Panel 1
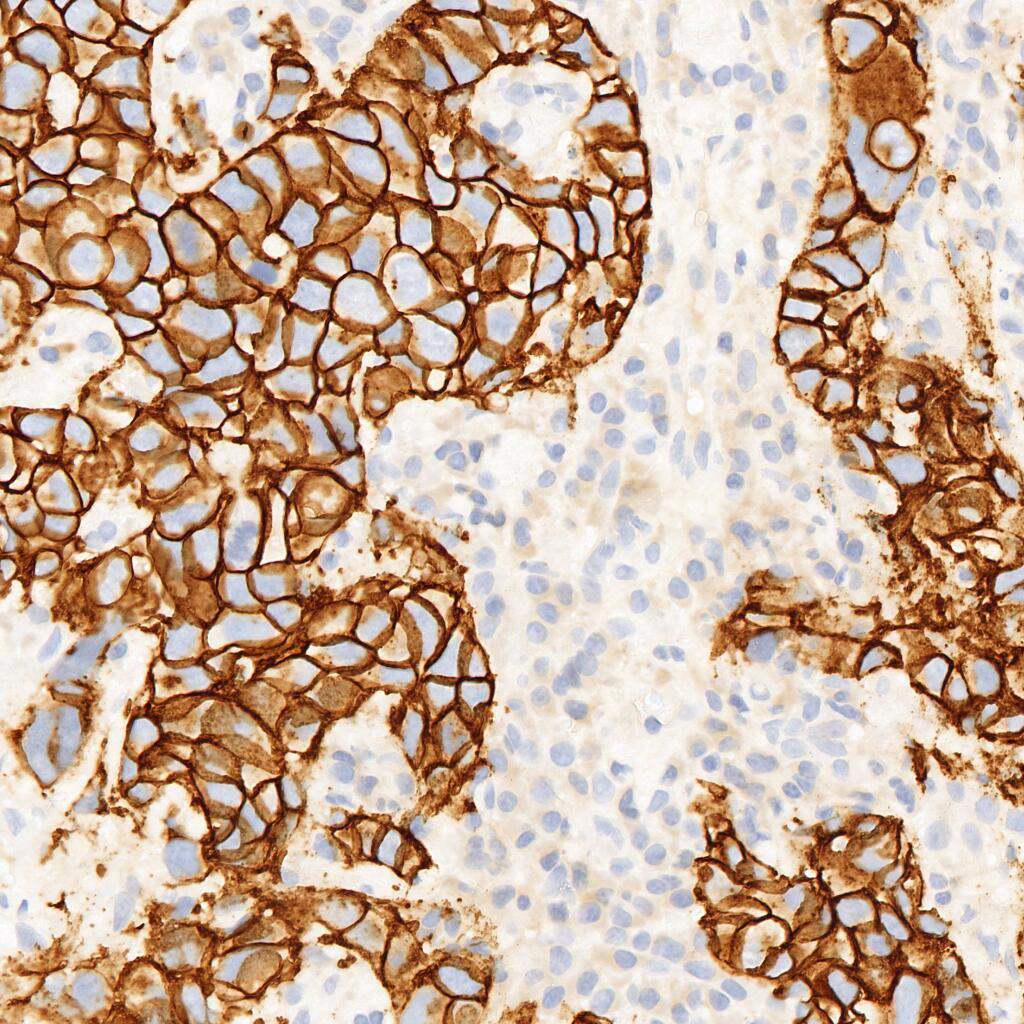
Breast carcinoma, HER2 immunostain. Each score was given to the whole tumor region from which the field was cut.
The region is positive for HER2 by immunohistochemistry (score 3+).
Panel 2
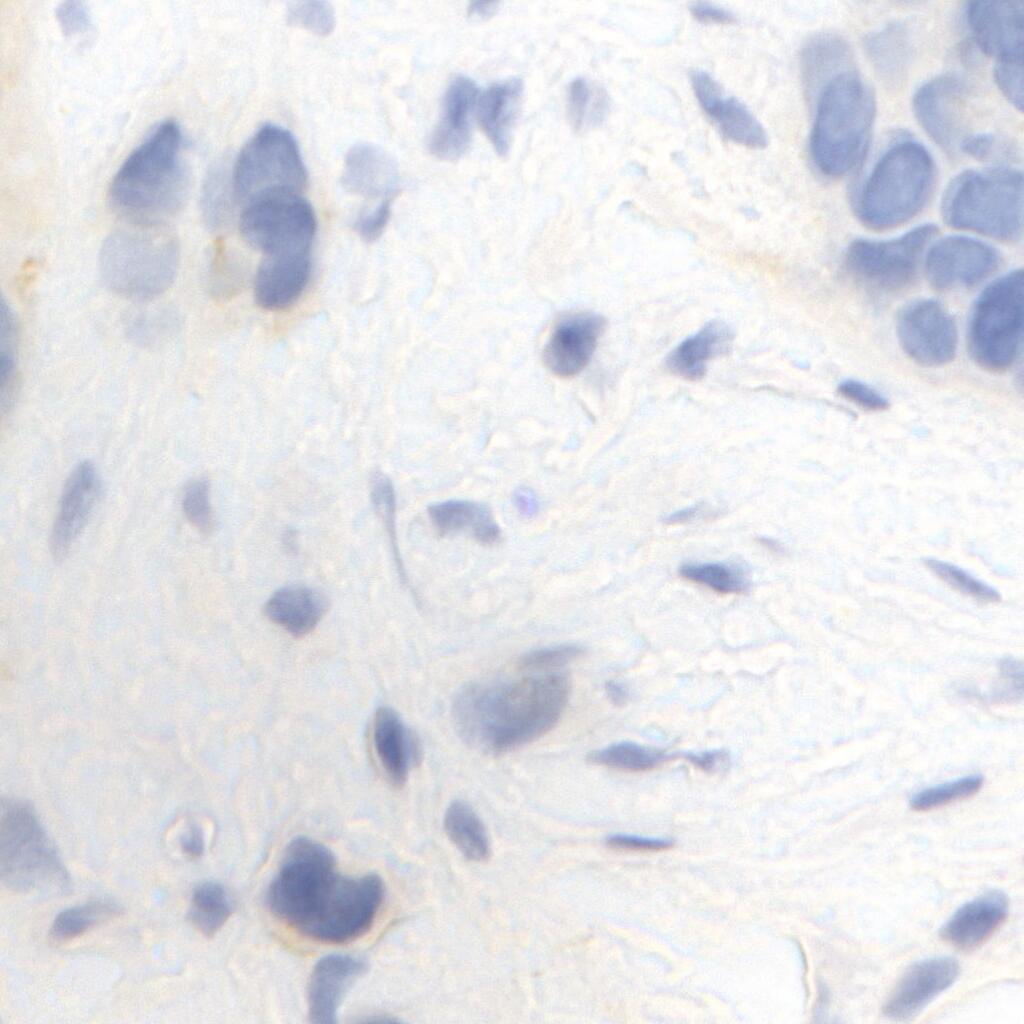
The region is negative for HER2 by immunohistochemistry (score 0).
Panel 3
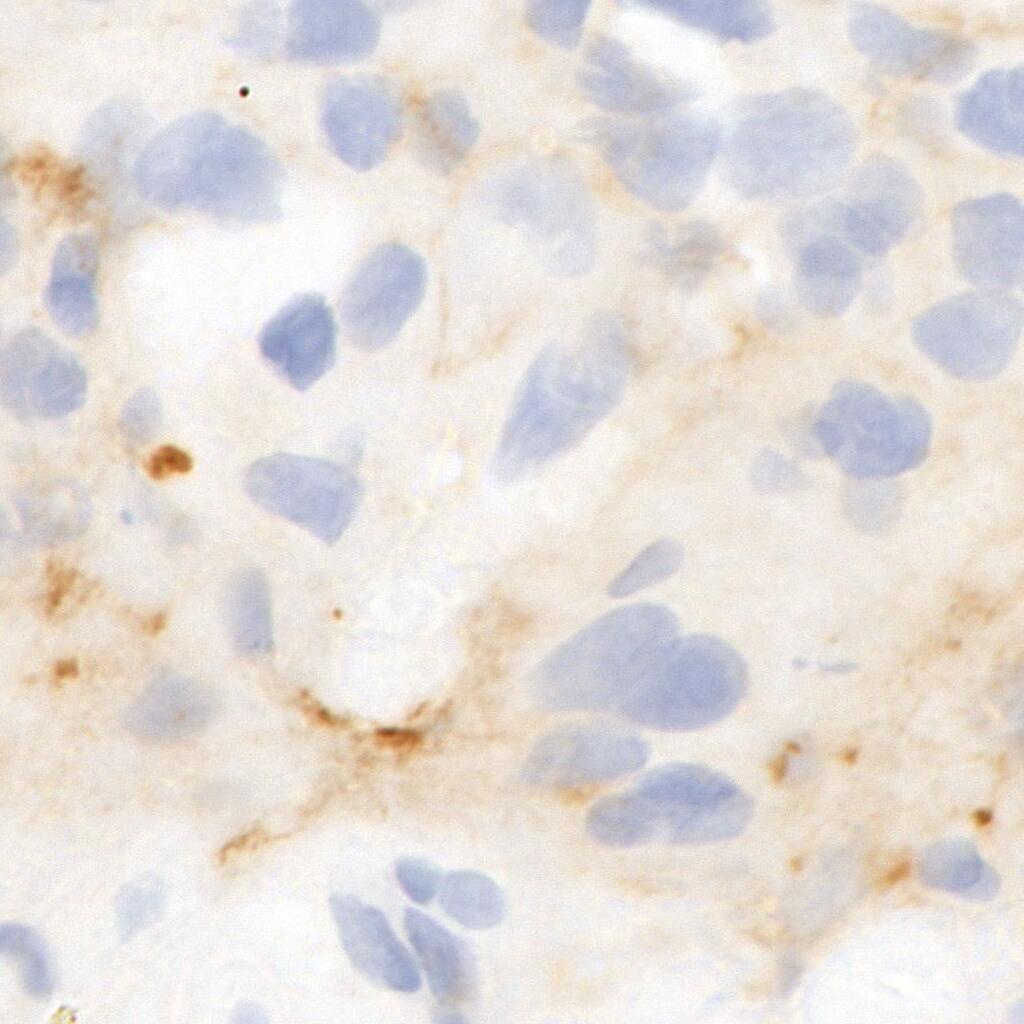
The region scores 1+, which is negative.
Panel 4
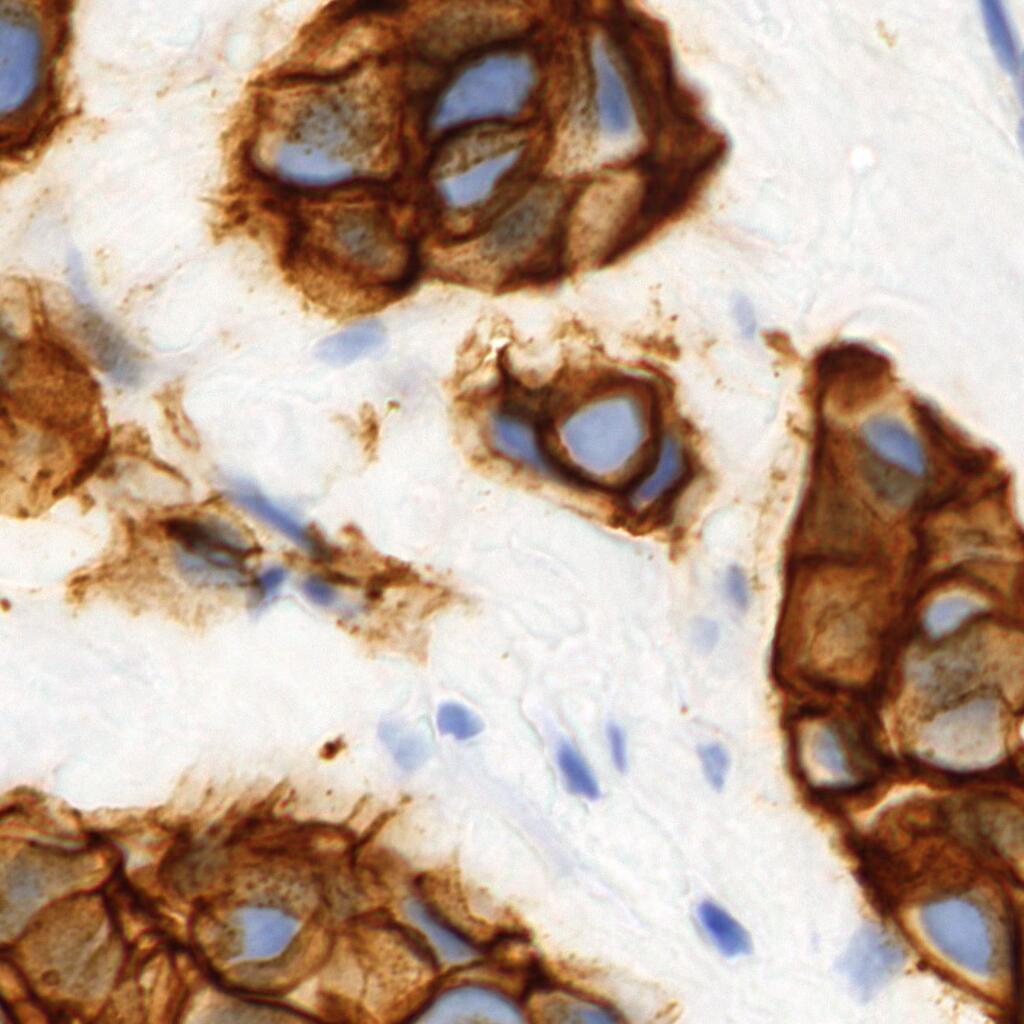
The region is positive for HER2 by immunohistochemistry (score 3+).